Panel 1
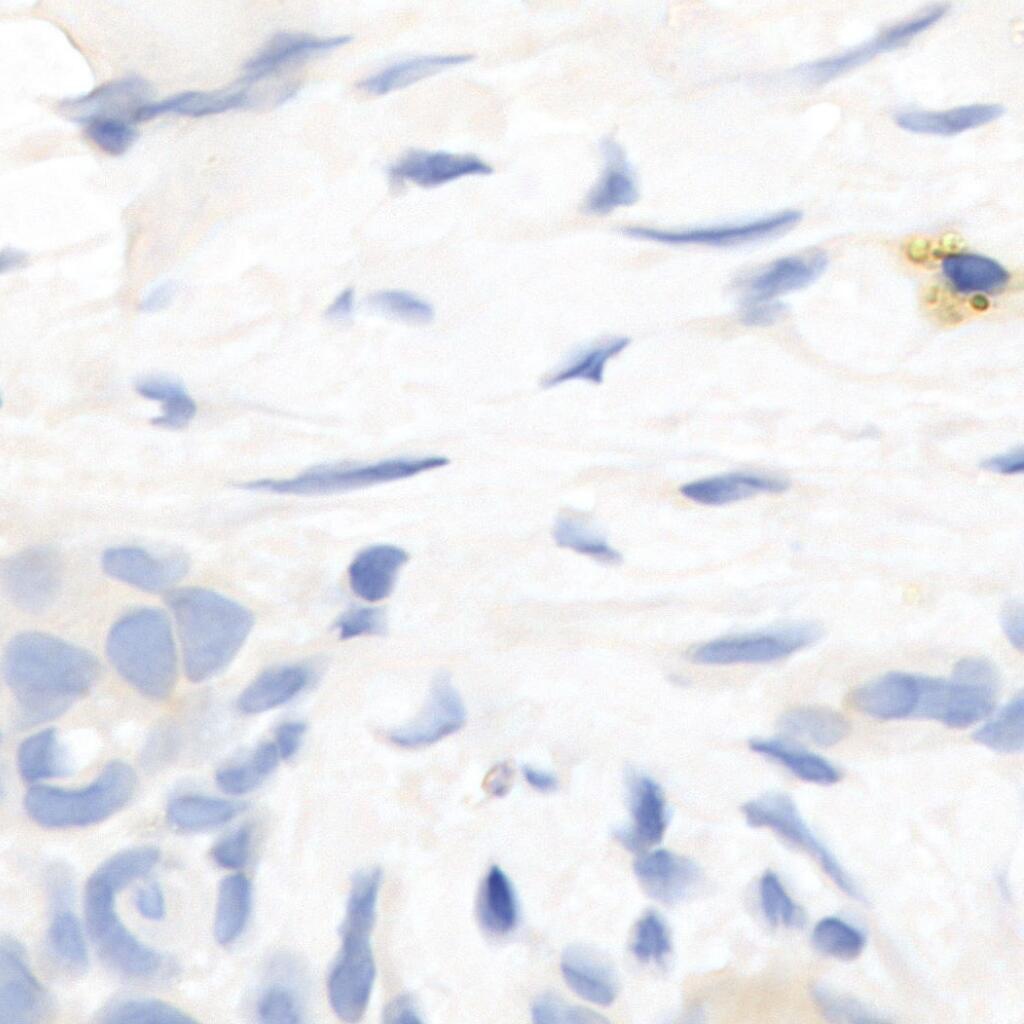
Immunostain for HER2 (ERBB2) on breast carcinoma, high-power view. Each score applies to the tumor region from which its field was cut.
The region scores 0, which is negative. A patient's HER2 score is read over the whole tumor, not one field.
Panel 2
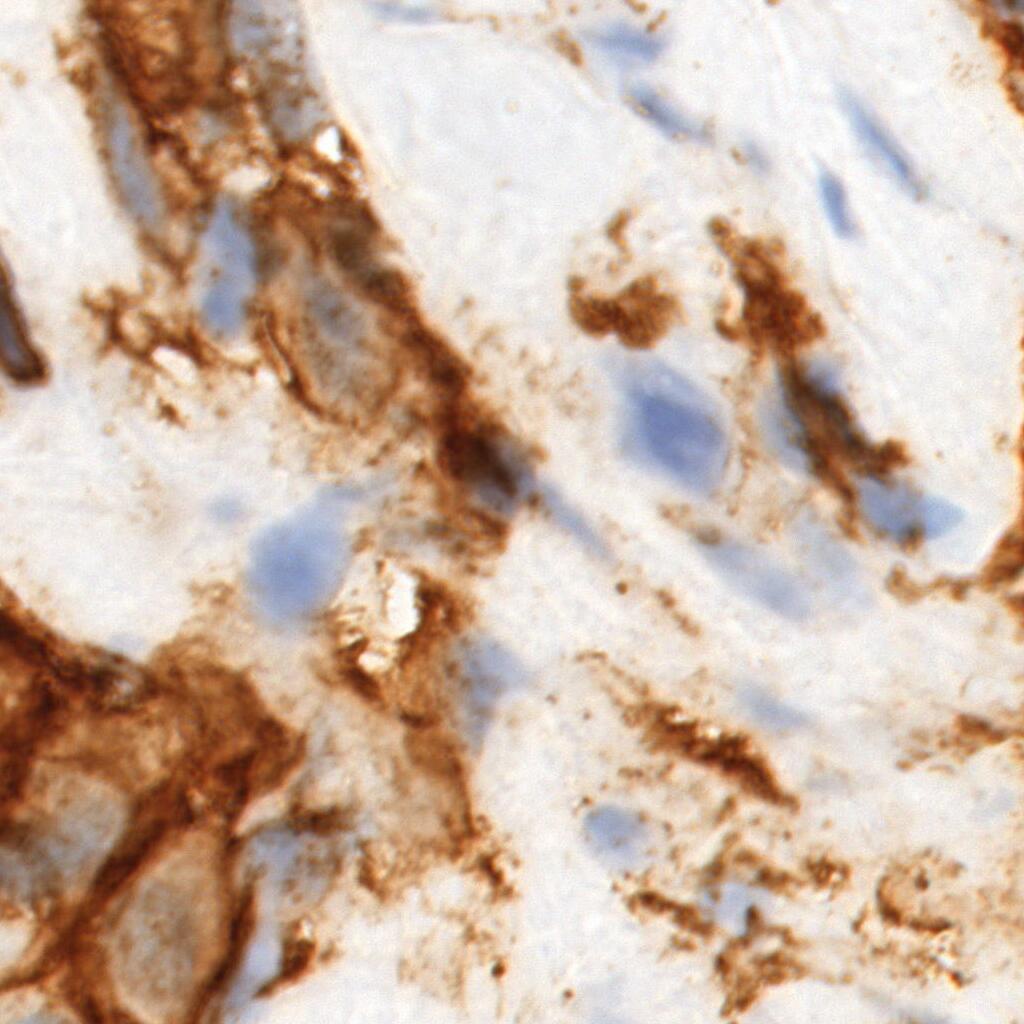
IHC score of the tumor region: 3+, positive. This score means strong, complete circumferential membrane staining in more than 10% of tumor cells.
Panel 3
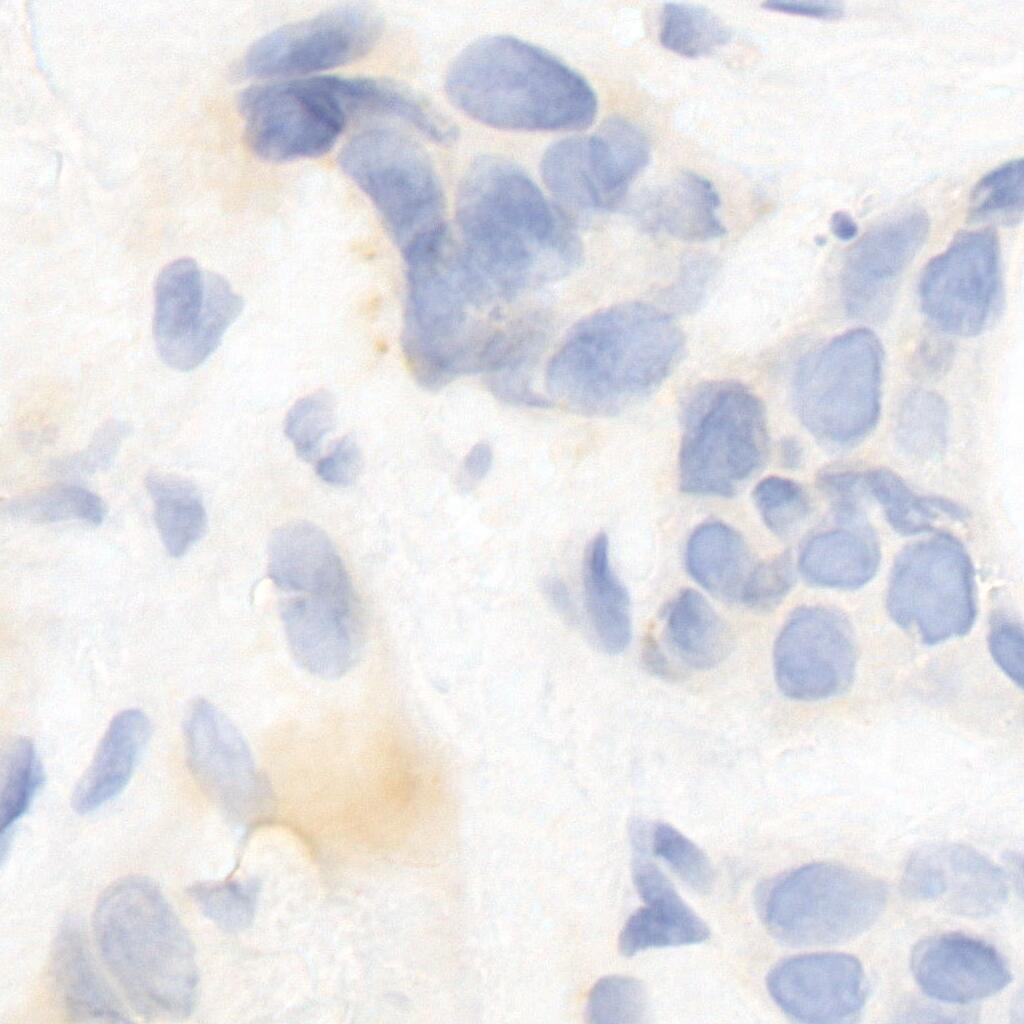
Region's HER2 IHC score: 0 (negative).